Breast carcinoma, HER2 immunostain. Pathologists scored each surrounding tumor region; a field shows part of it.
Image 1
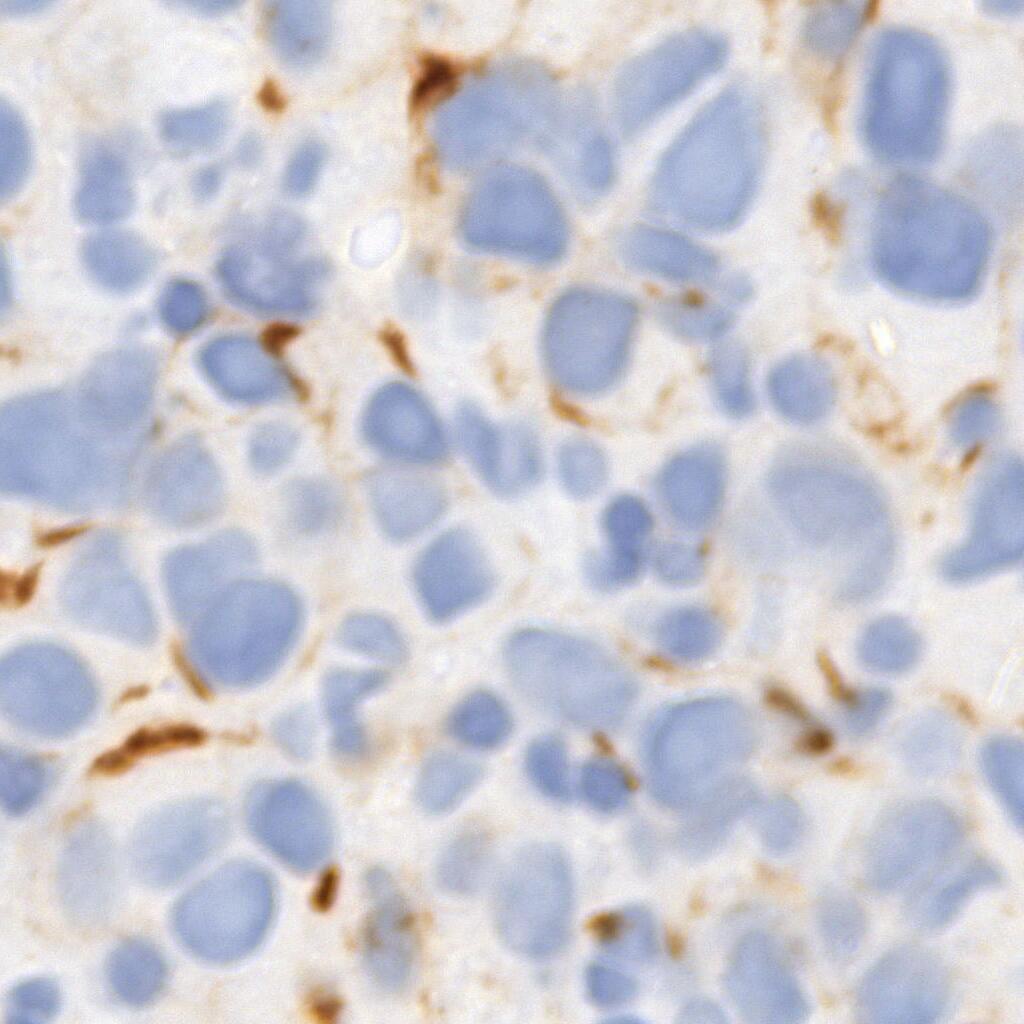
HER2 score of the region: 1+
Interpretation: negative
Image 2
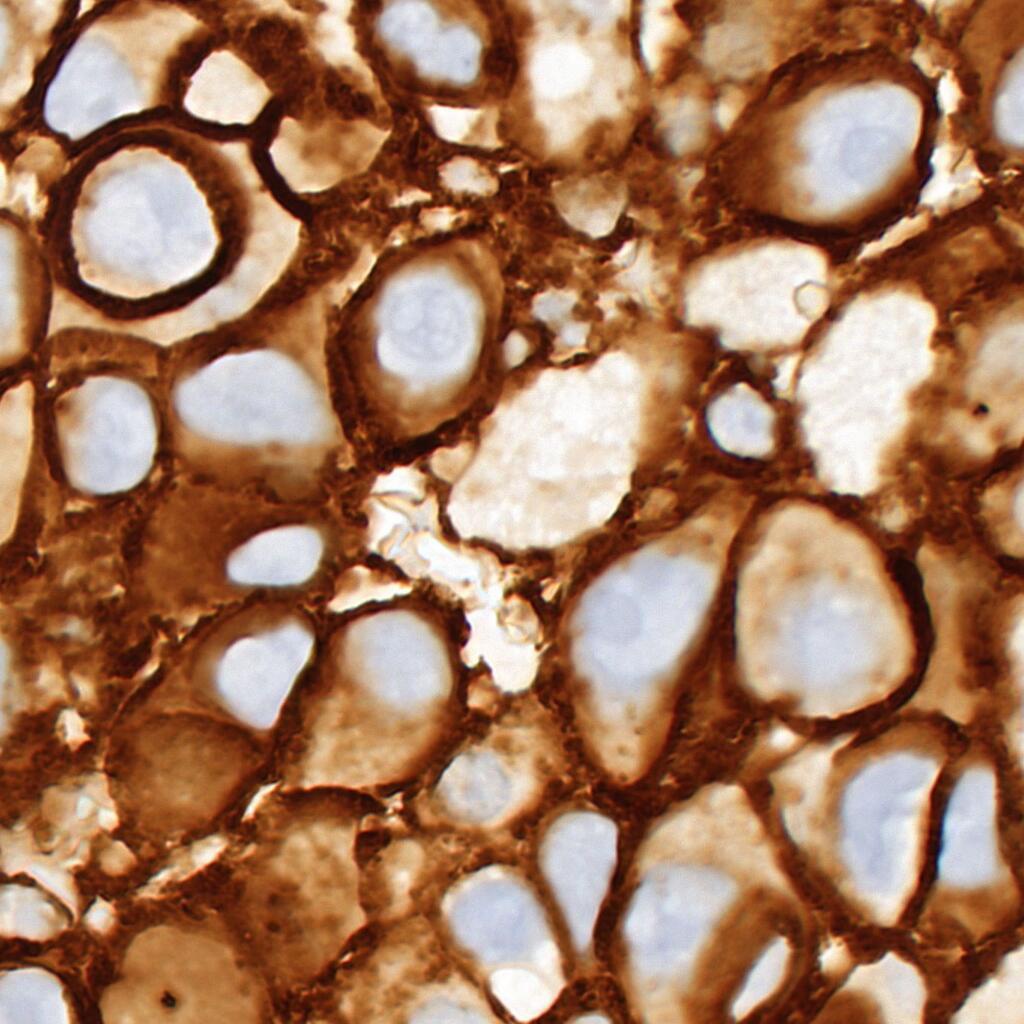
HER2 score of the region: 3+
Interpretation: positive
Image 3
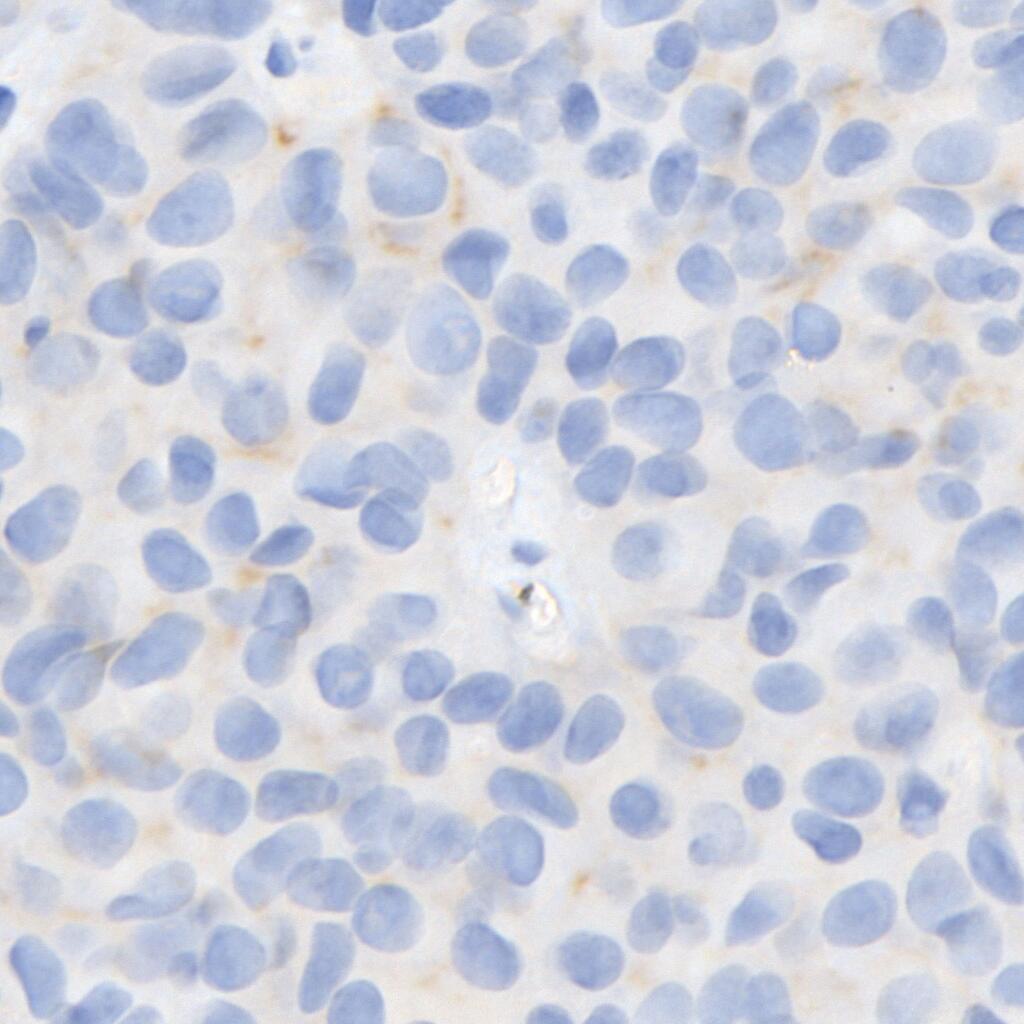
HER2 score of the region: 0
Interpretation: negative
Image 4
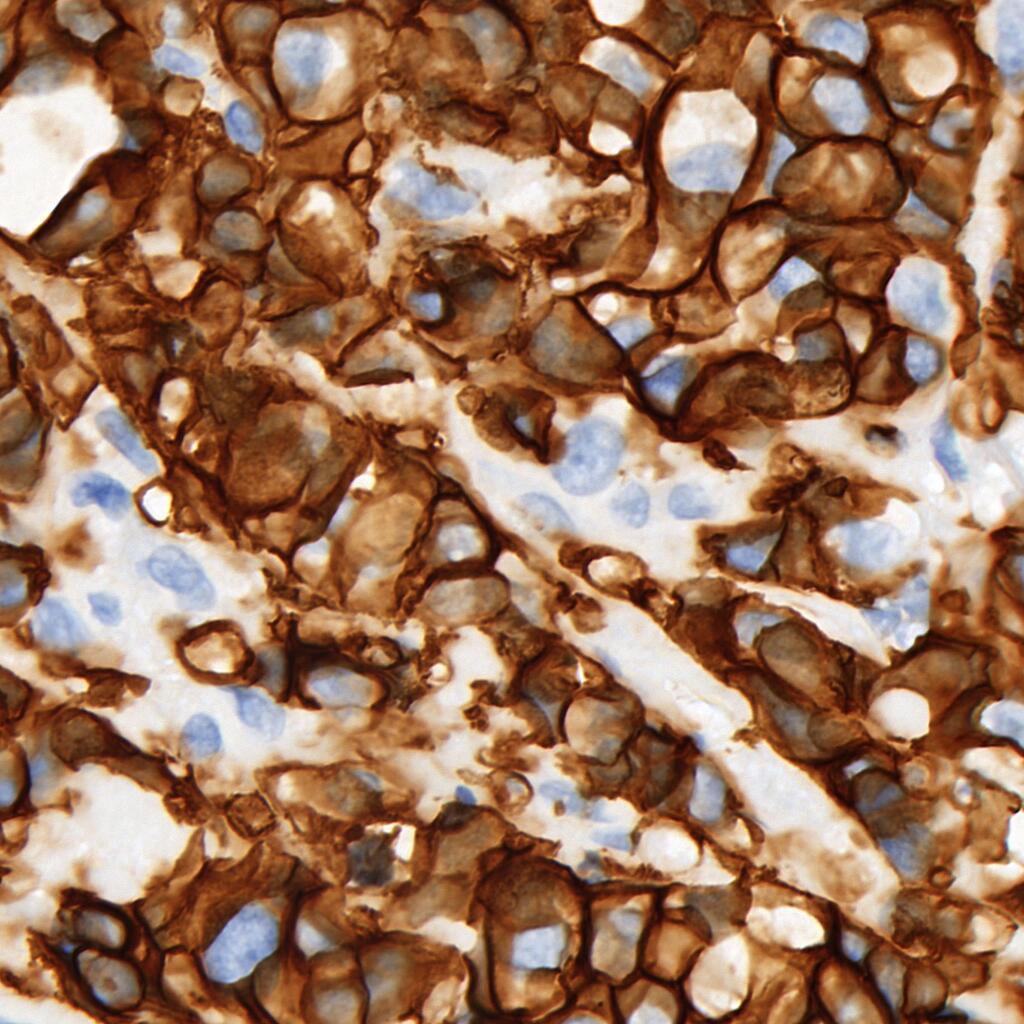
Region's HER2 IHC score: 3+
Interpretation: positive